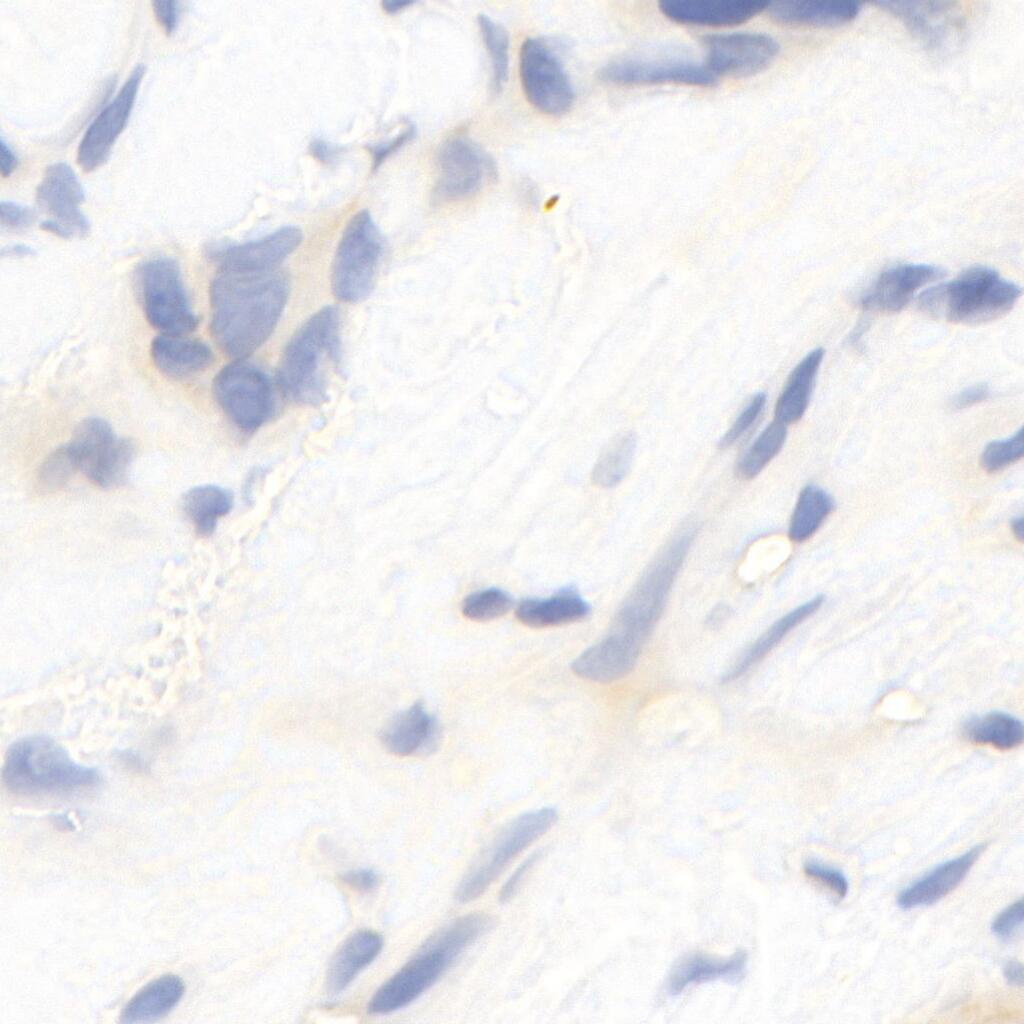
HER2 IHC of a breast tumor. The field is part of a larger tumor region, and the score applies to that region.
The region scores 0, which is negative.